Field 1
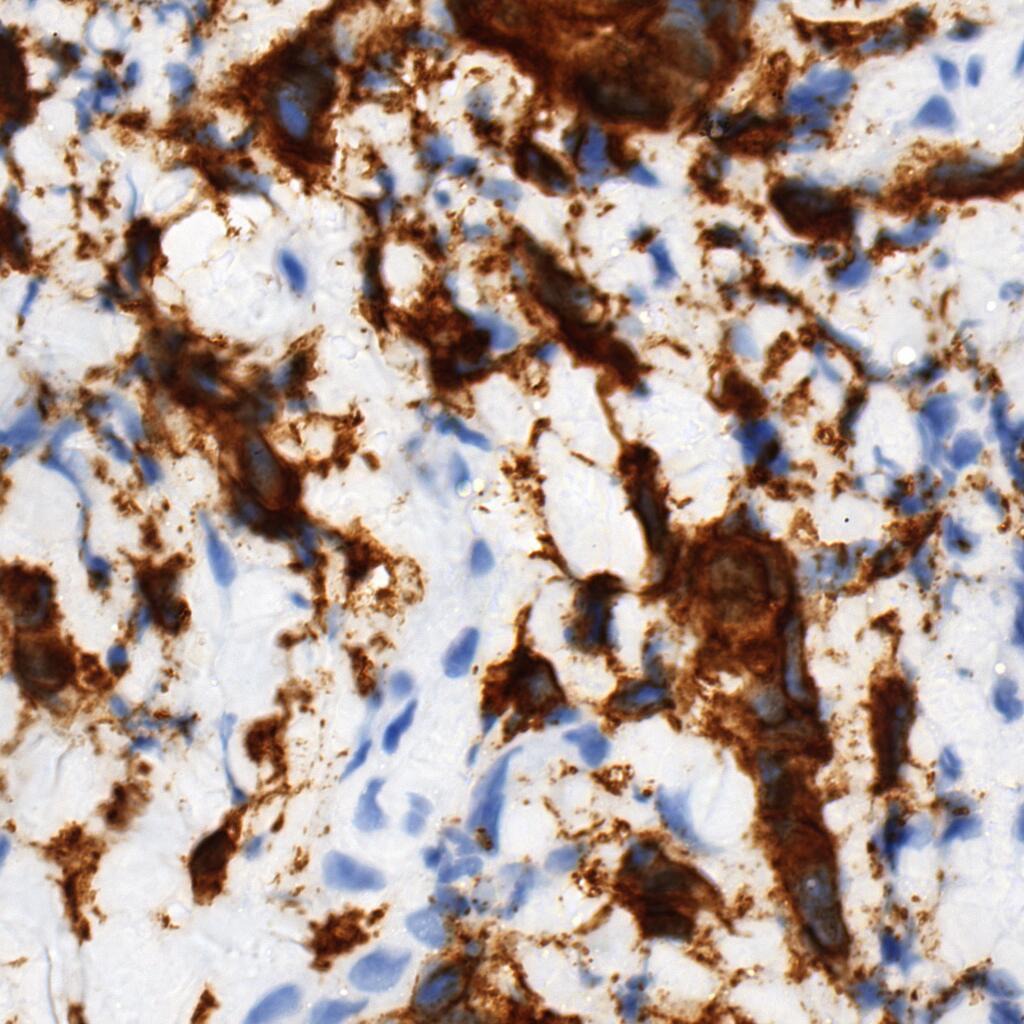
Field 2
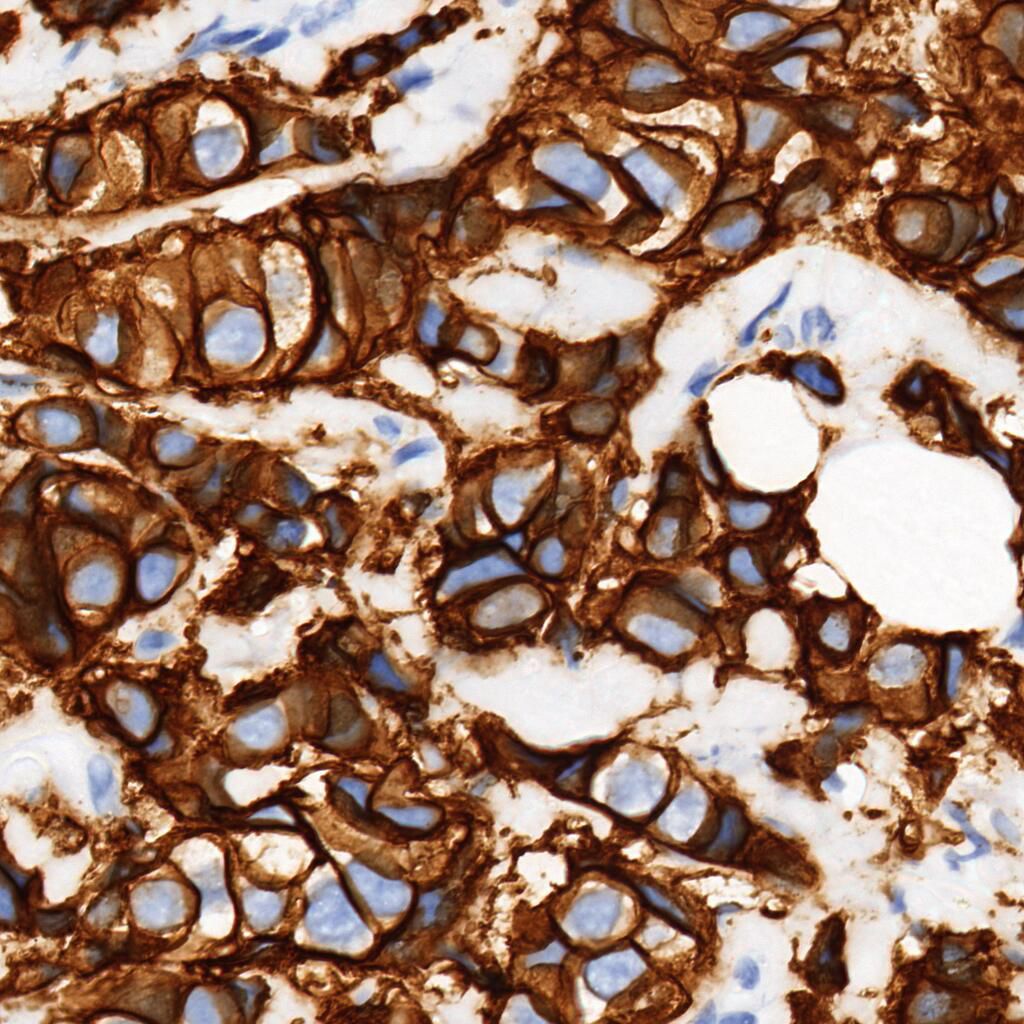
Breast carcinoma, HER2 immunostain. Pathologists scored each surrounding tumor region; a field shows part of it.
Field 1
{"region_her2_score": "3+", "interpretation": "positive"}
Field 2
{"region_her2_ihc_score": "3+", "interpretation": "positive"}